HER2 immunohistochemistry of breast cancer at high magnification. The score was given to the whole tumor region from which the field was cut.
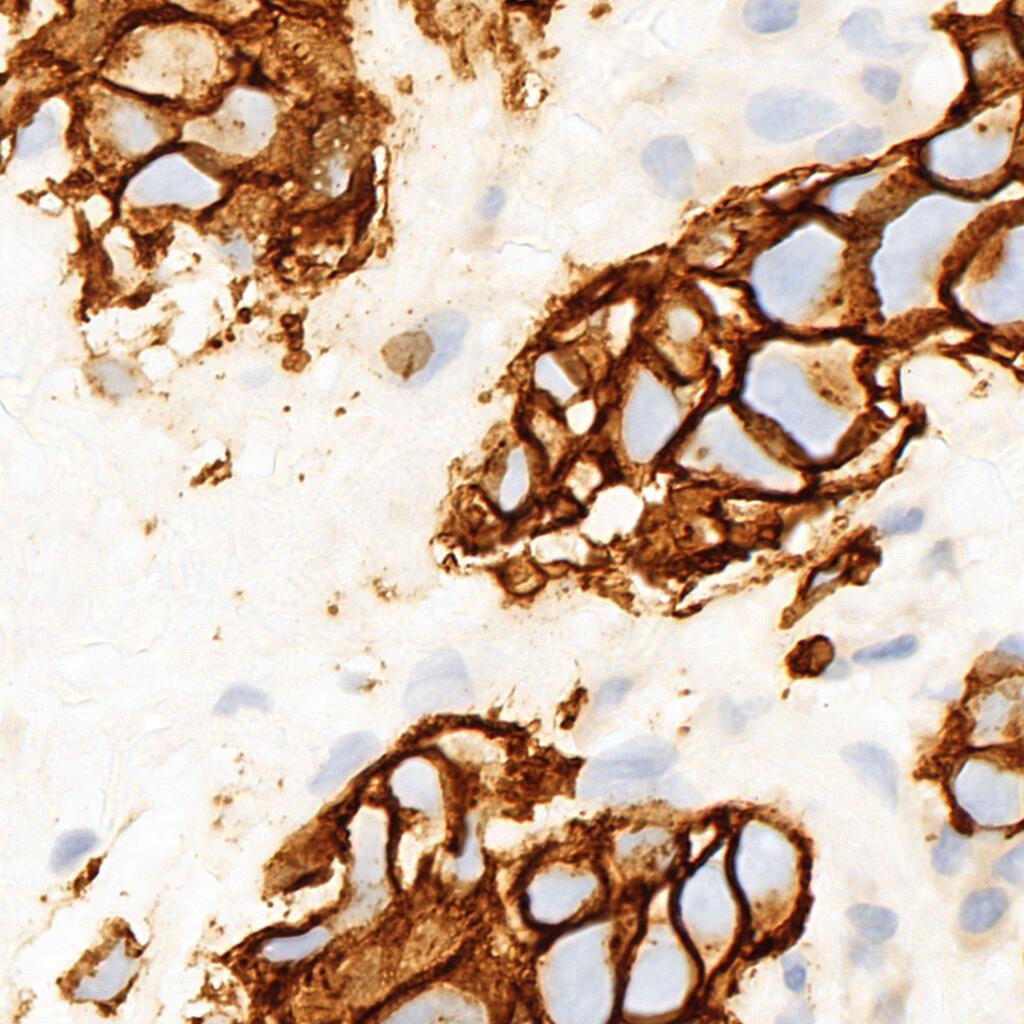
{"region_her2_ihc_score": "3+", "interpretation": "positive"}